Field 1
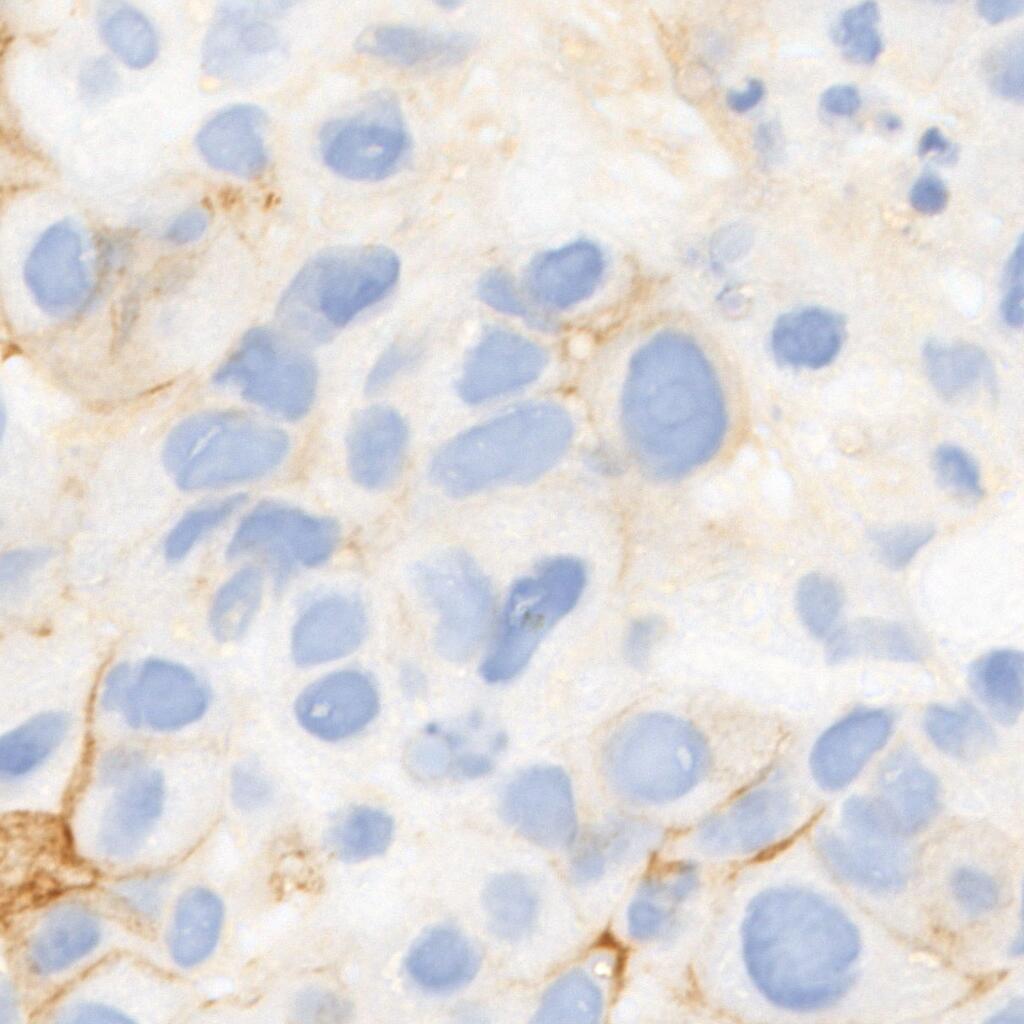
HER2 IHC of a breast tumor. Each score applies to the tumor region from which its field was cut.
{"region_her2_score": "1+", "interpretation": "negative"}
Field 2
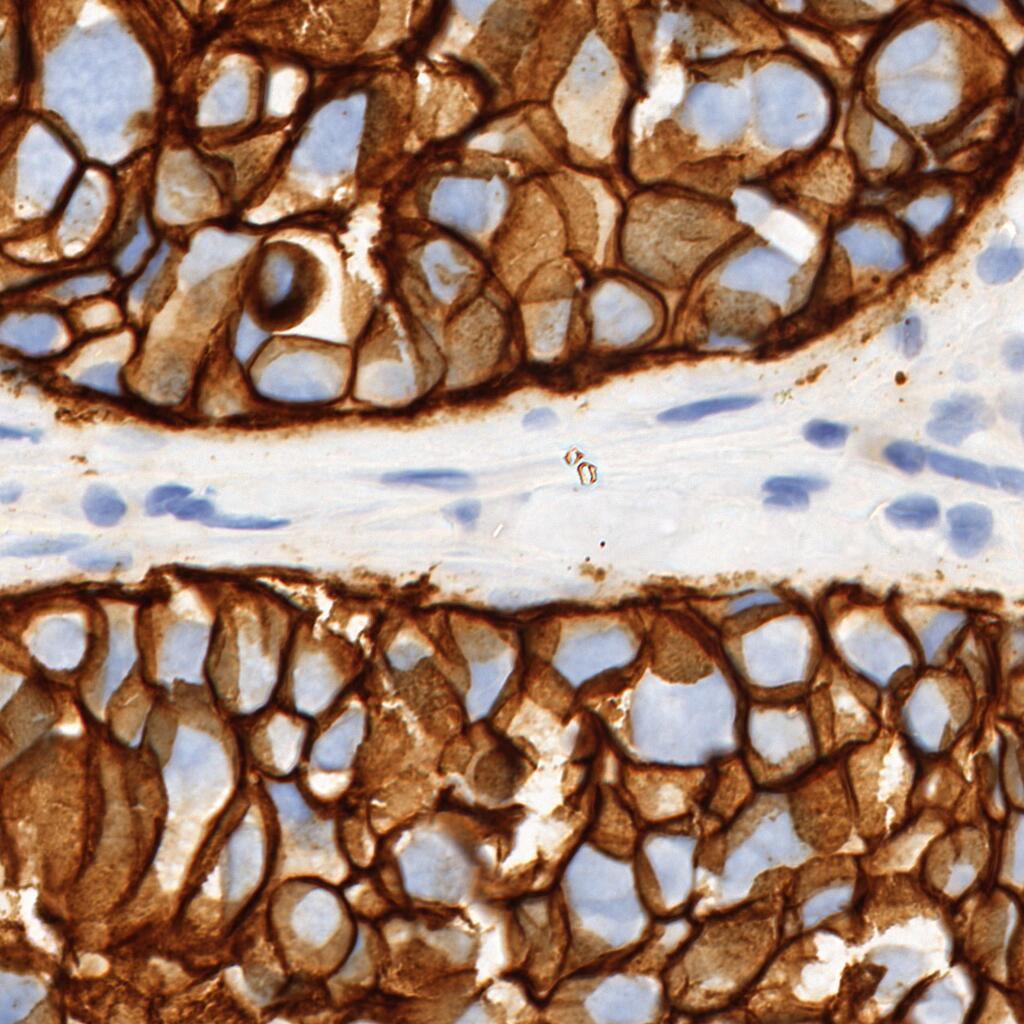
{"region_her2_ihc_score": "3+", "interpretation": "positive"}
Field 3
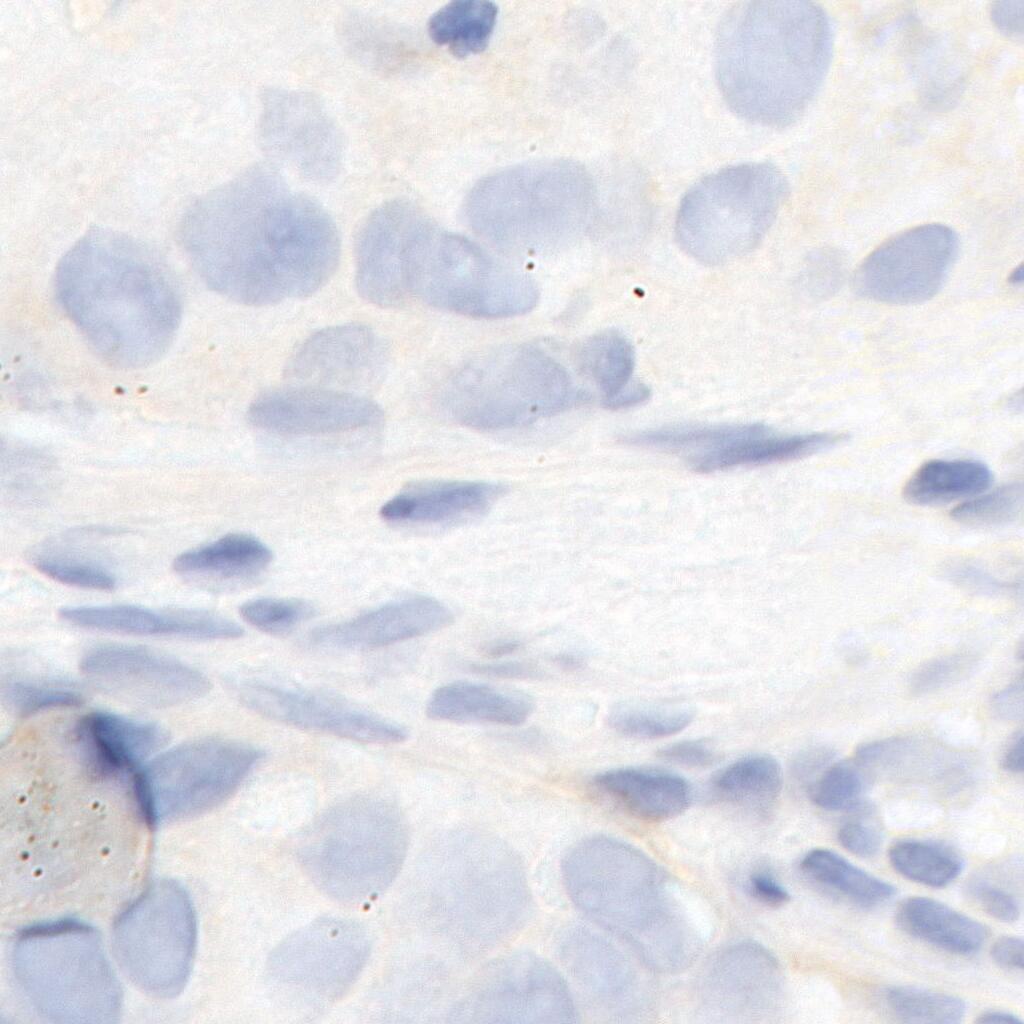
{"region_her2_score": "0", "interpretation": "negative"}